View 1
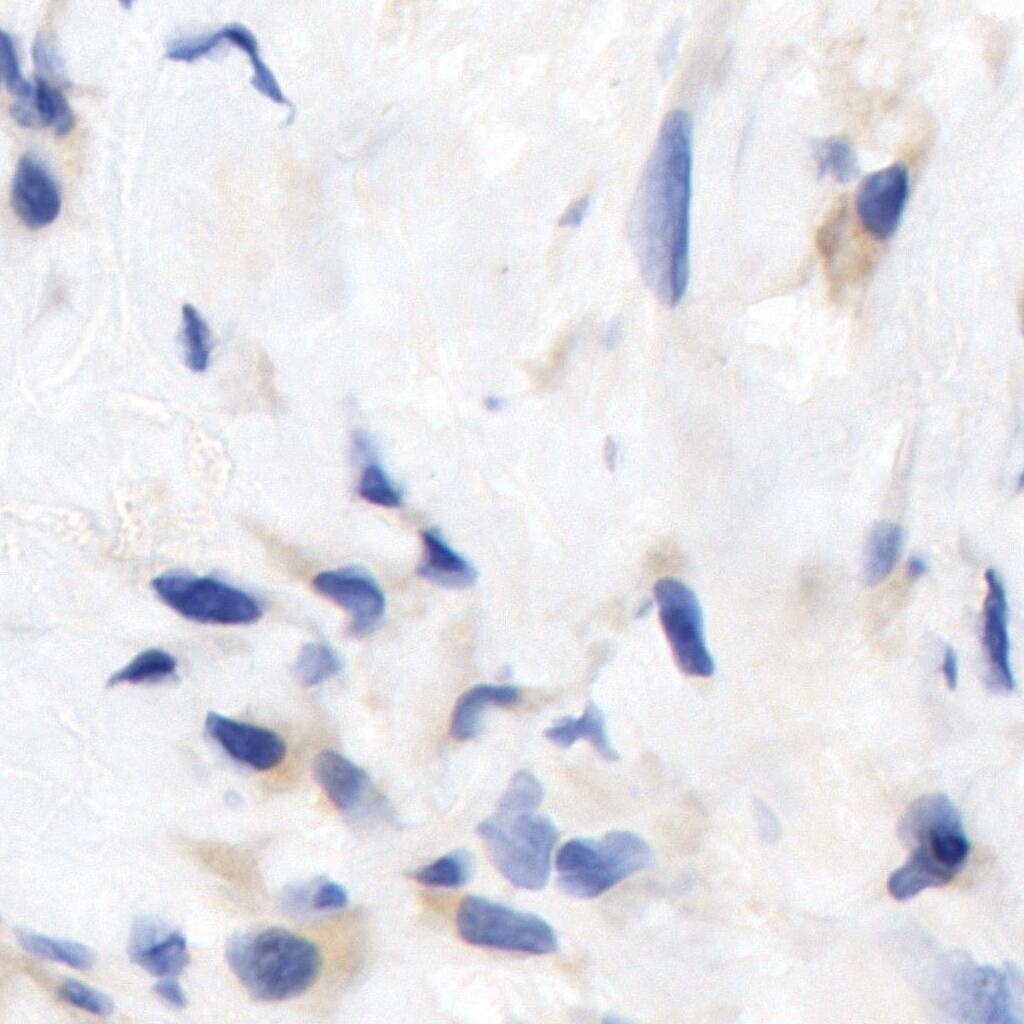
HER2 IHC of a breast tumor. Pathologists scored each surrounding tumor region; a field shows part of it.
IHC score of the tumor region: 0, negative.
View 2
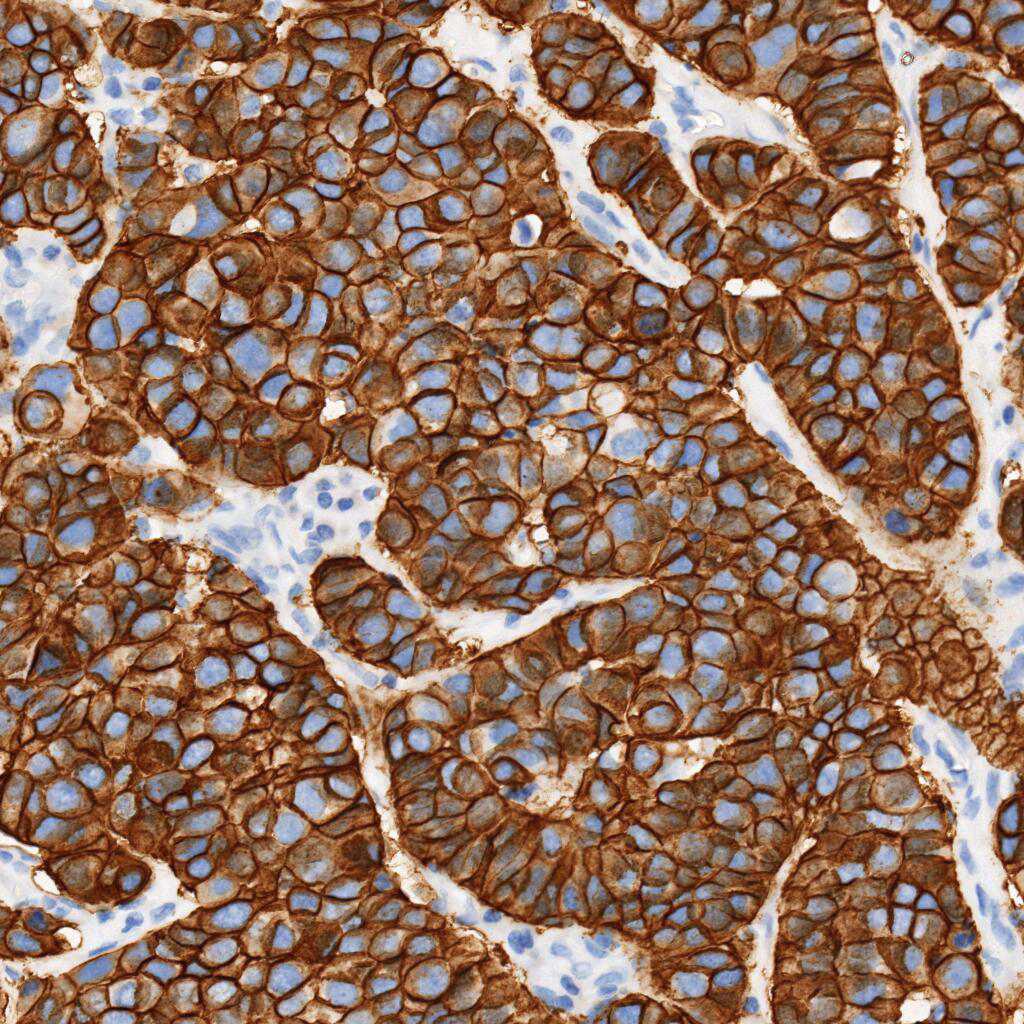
The region scores 3+, which is positive.
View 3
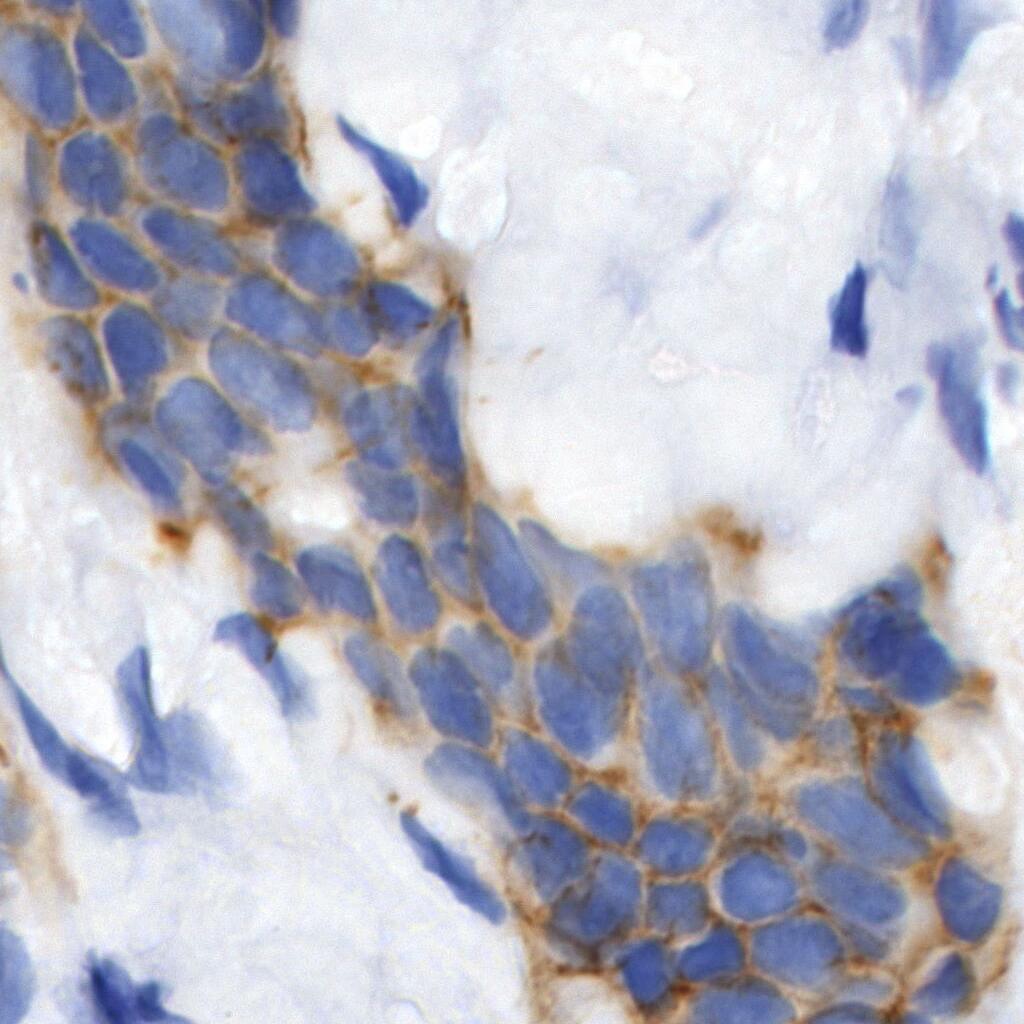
HER2 score of the region: 1+, negative.
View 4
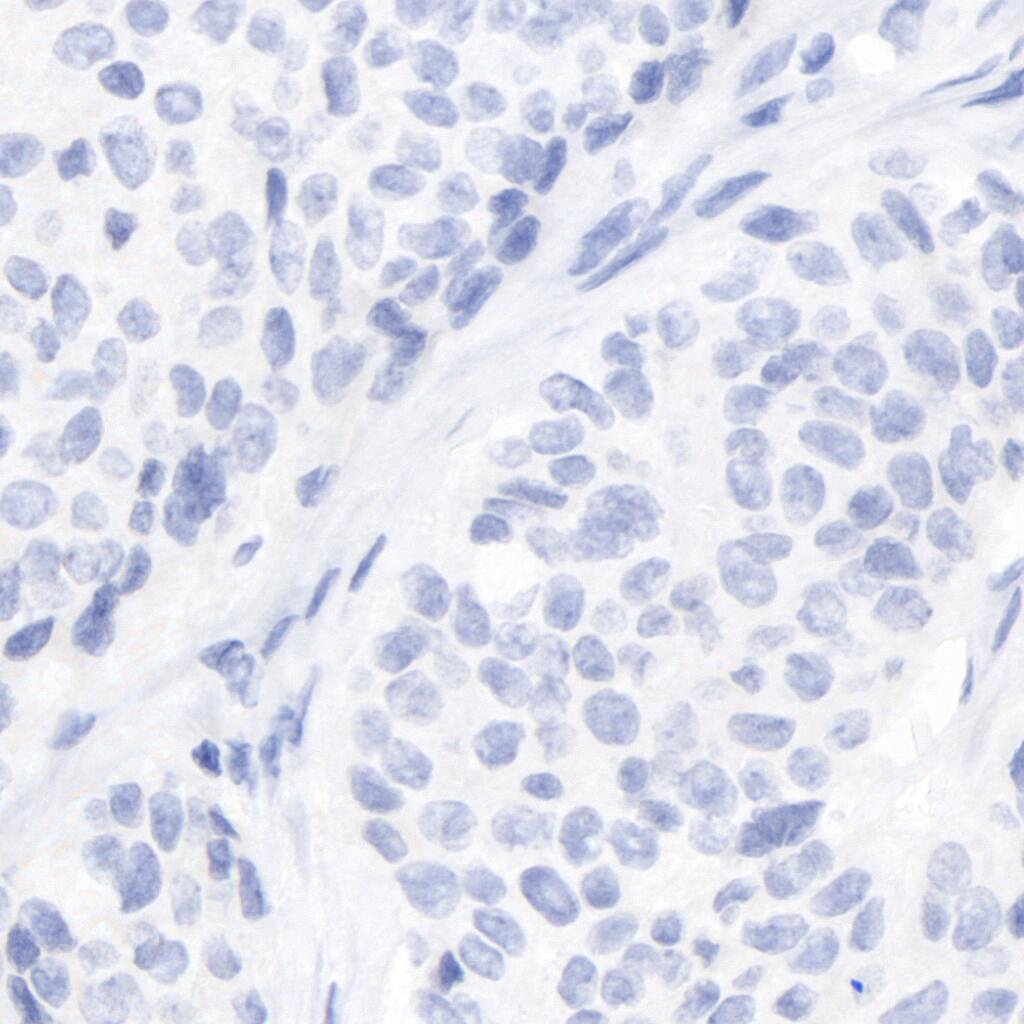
The region scores 0, which is negative.